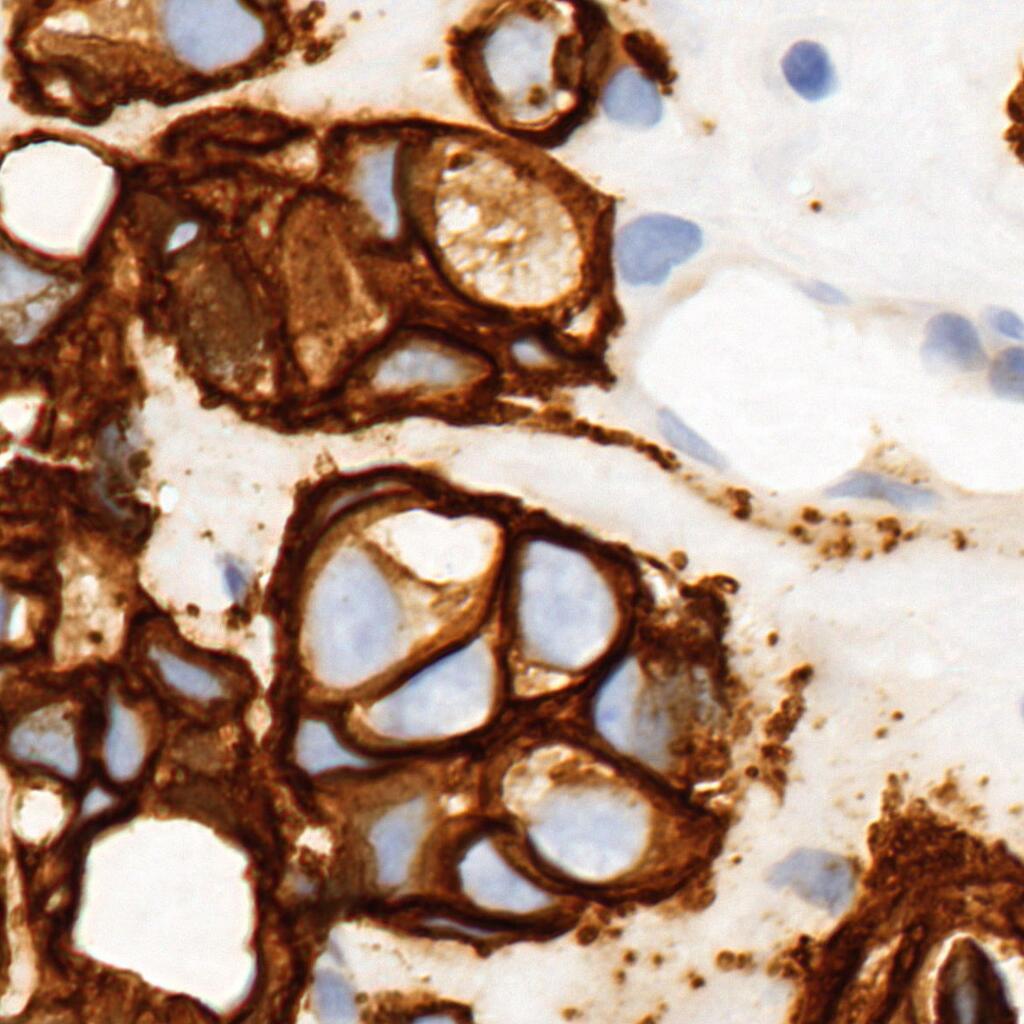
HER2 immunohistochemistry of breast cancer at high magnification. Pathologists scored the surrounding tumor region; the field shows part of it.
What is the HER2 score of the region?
The region is positive for HER2 by immunohistochemistry (score 3+).